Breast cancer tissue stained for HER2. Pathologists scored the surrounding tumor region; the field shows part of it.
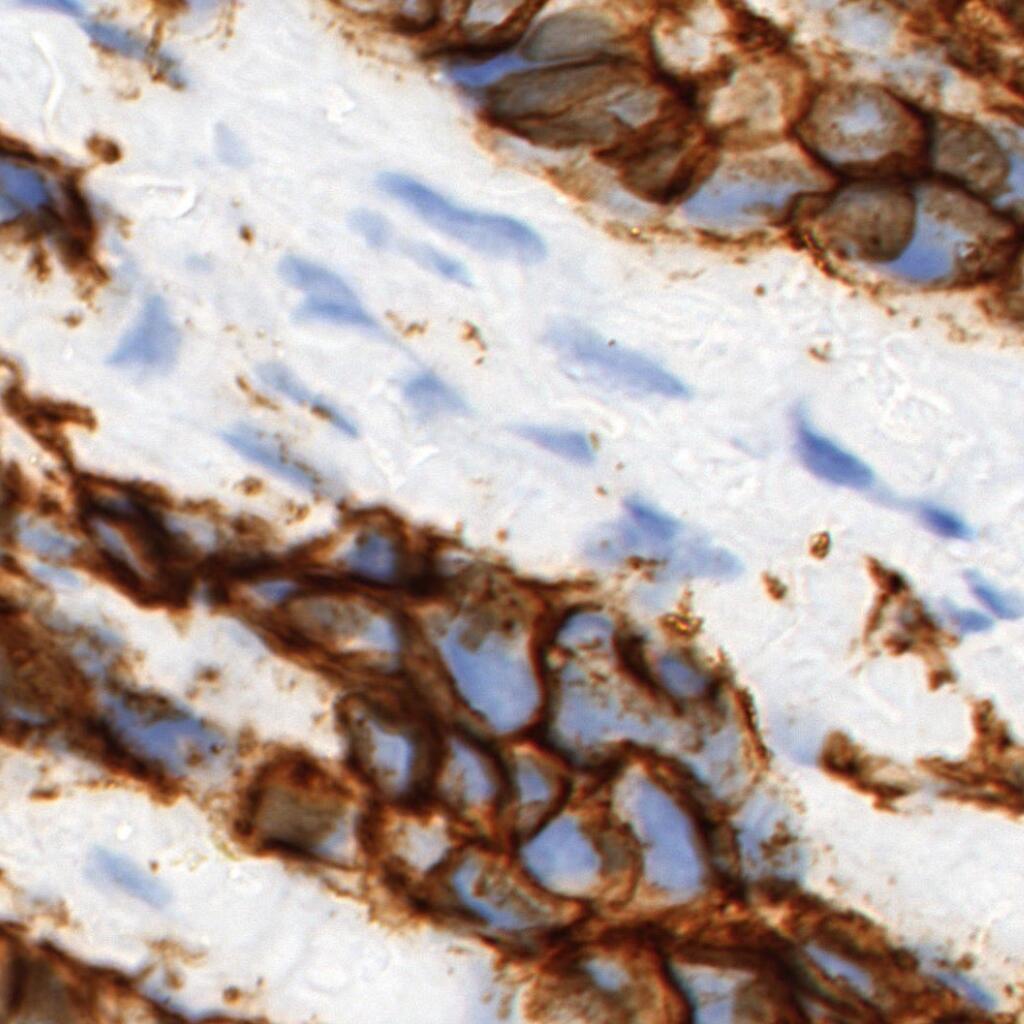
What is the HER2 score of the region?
IHC score of the tumor region: 3+ (positive).